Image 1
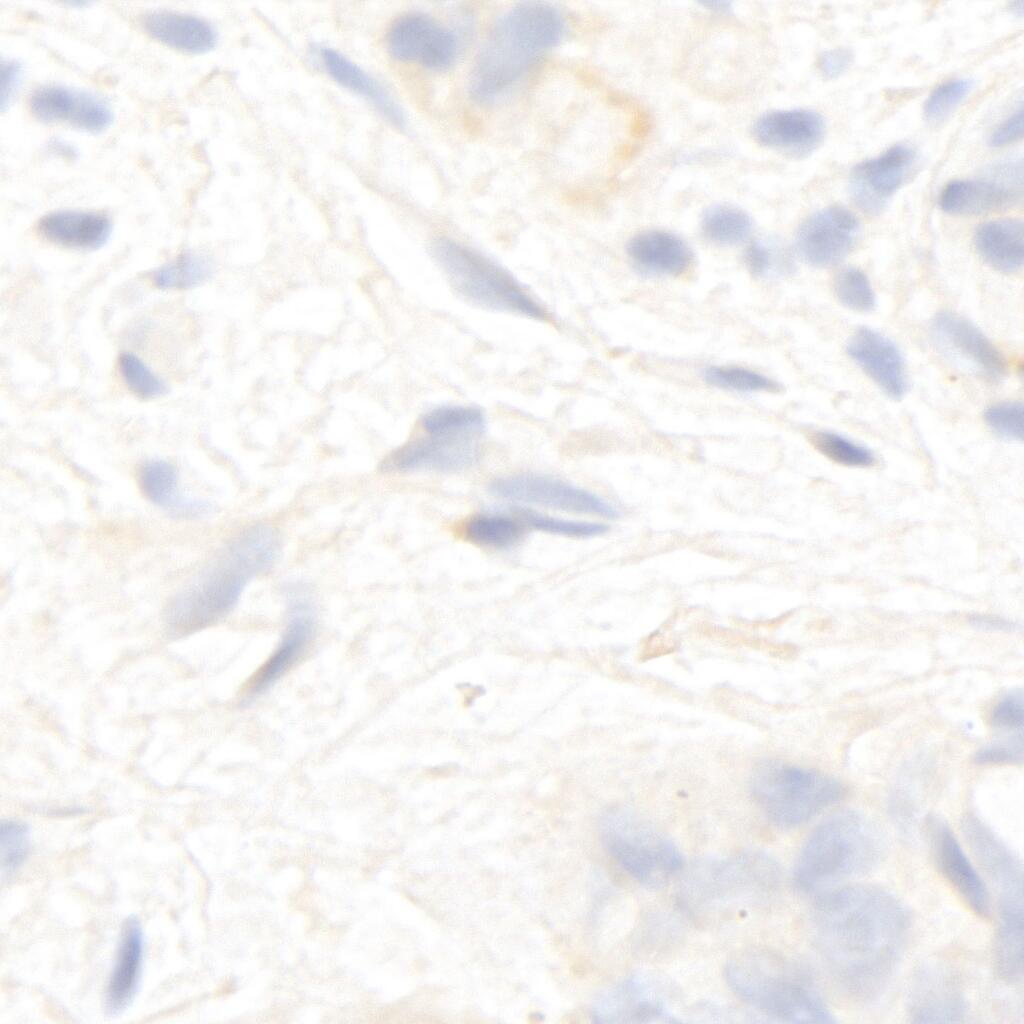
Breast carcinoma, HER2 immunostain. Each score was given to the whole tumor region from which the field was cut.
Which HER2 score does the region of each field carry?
Region's HER2 IHC score: 0, negative.
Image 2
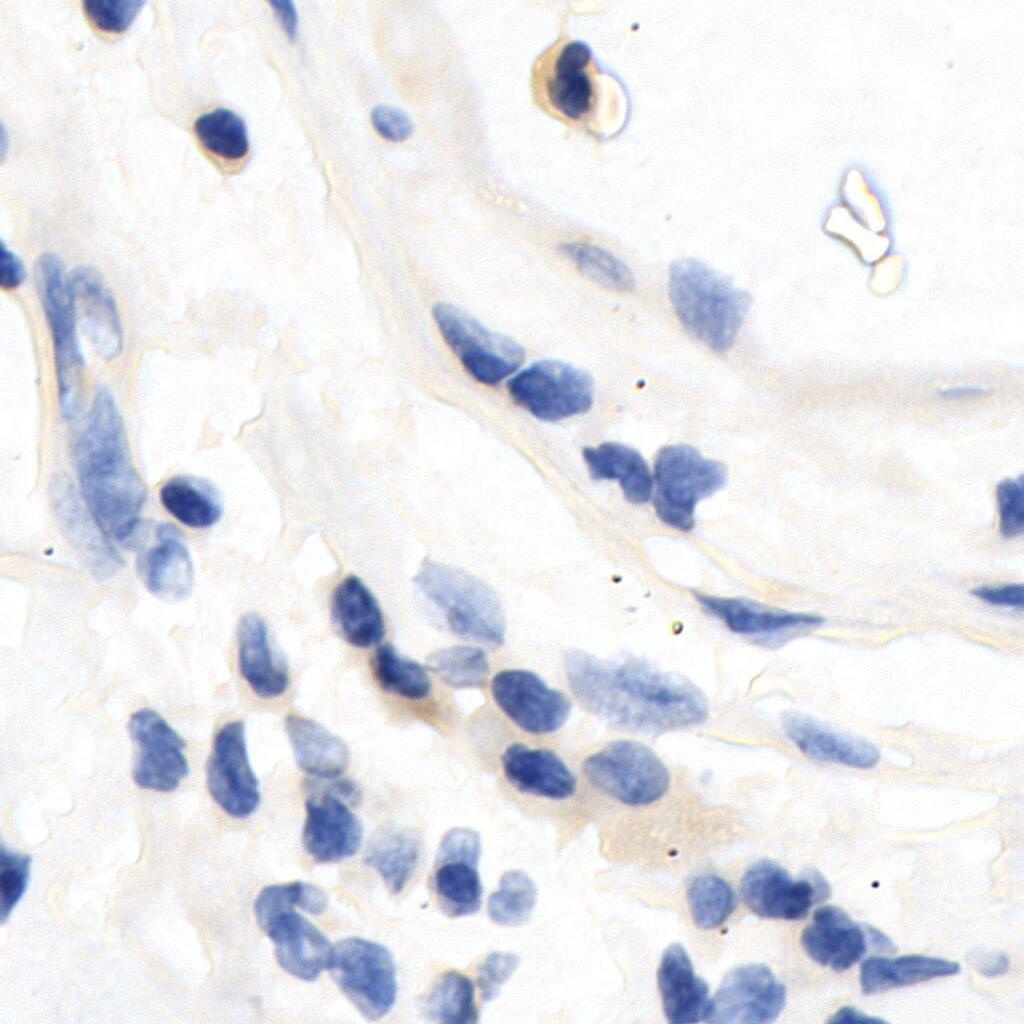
IHC score of the tumor region: 0 (negative).
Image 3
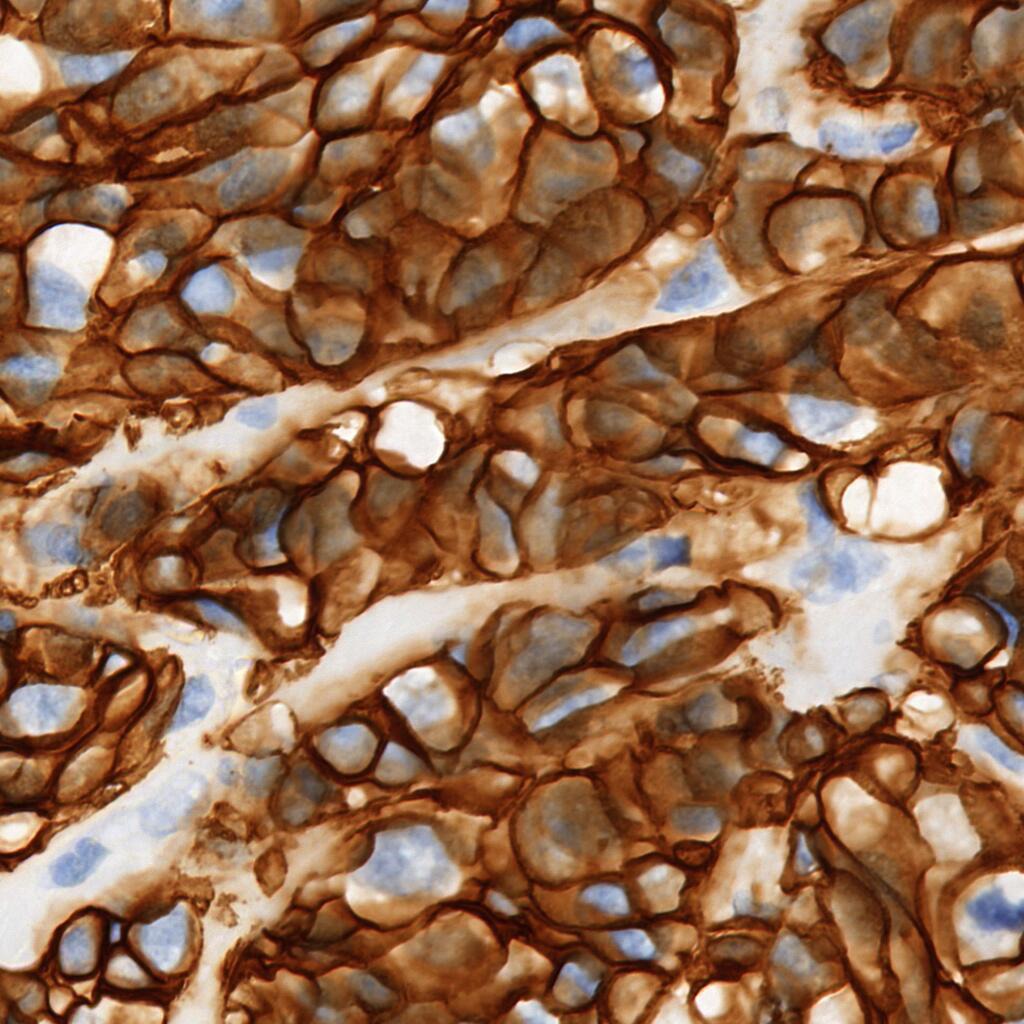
IHC score of the tumor region: 3+, positive. This score means intense, complete circumferential membrane staining in over 10% of tumor cells.